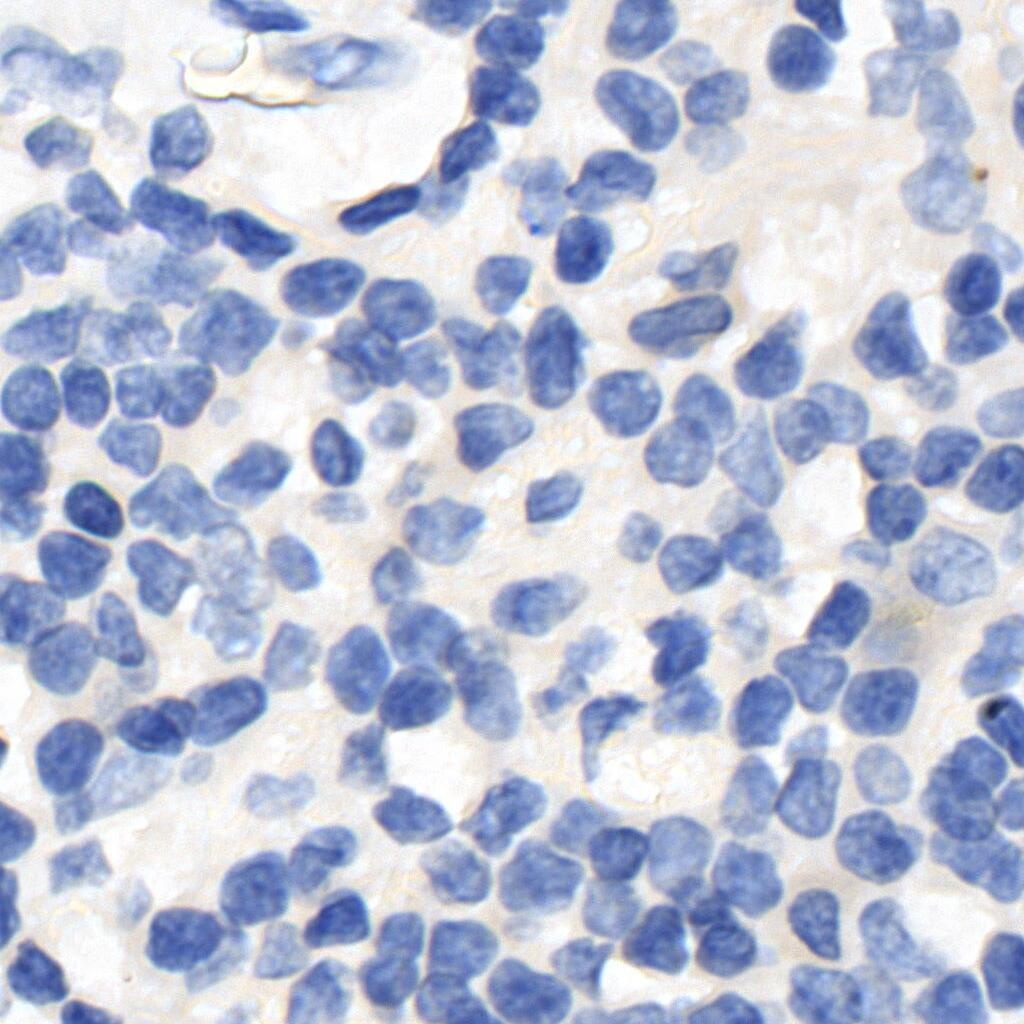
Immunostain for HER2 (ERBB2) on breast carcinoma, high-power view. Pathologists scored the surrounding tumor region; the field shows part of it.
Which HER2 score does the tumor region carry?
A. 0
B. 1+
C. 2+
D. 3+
A. 0